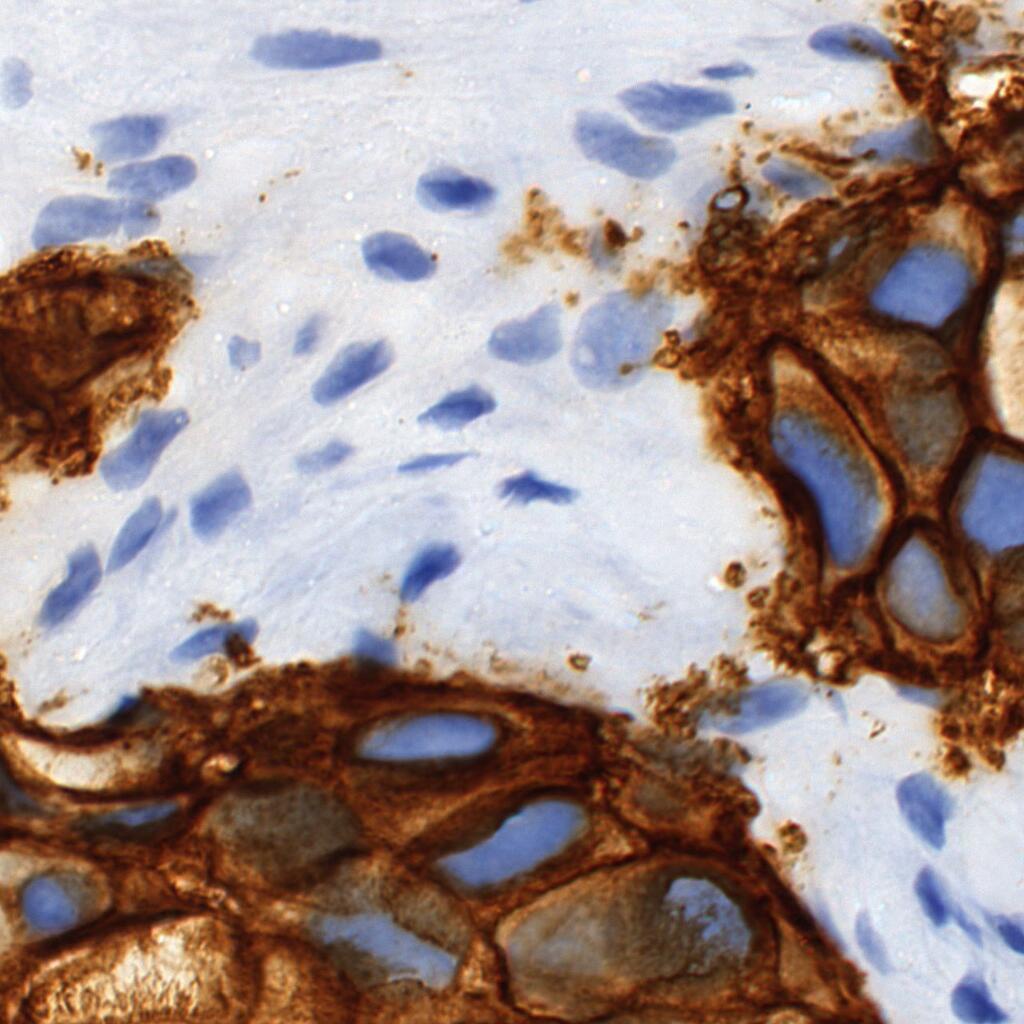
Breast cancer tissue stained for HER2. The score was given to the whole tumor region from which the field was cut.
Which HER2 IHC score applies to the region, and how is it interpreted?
Region's HER2 IHC score: 3+, positive. This score means strong, complete circumferential membrane staining in more than 10% of tumor cells.